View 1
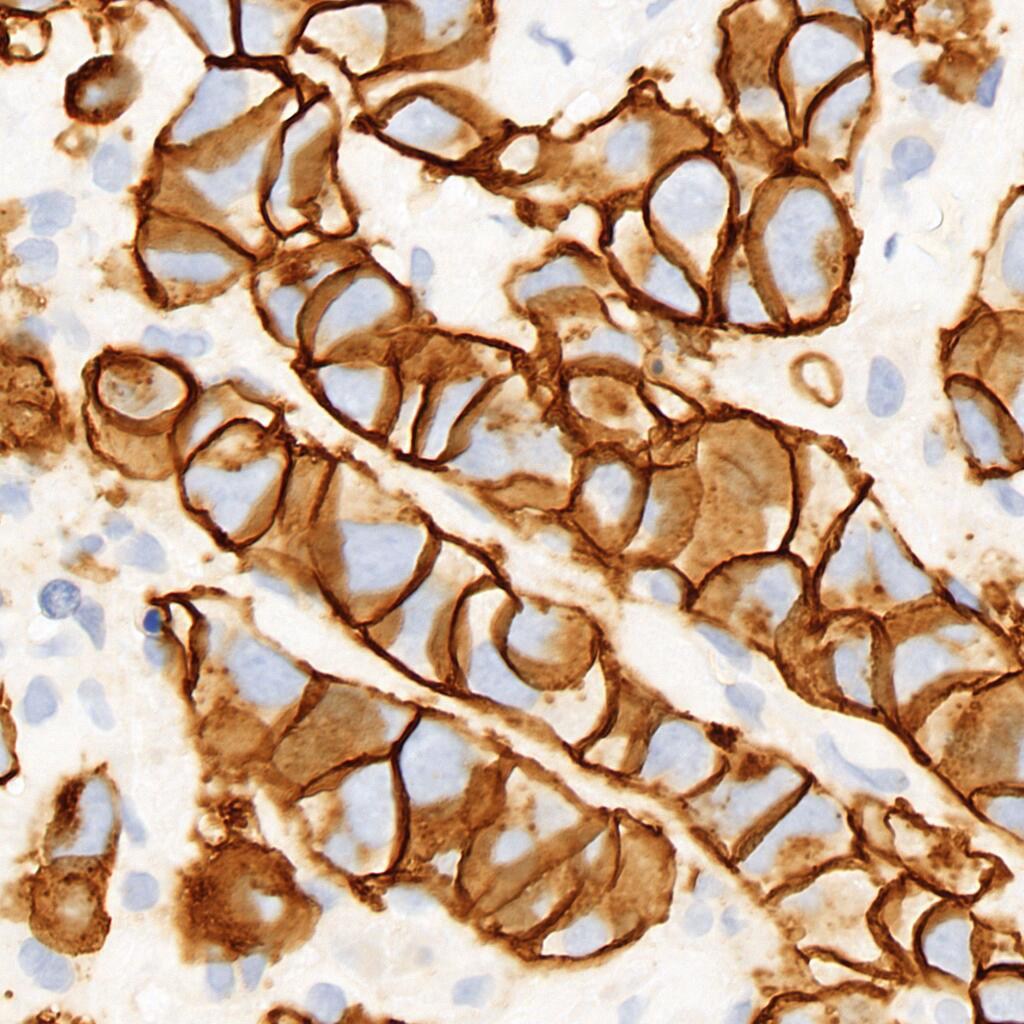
Breast carcinoma, HER2 immunostain.
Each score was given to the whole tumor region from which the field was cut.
IHC score of the tumor region: 3+
Interpretation: positive
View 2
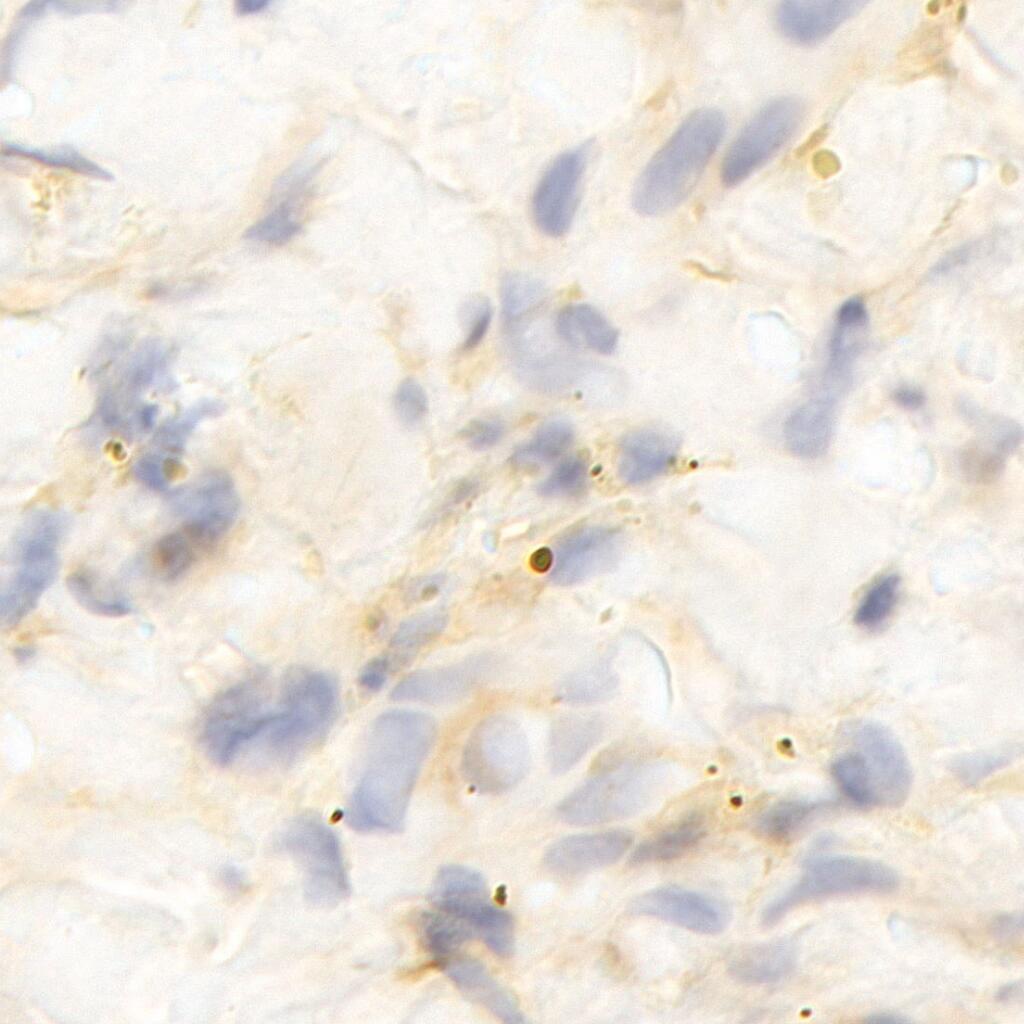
IHC score of the tumor region: 1+
Interpretation: negative
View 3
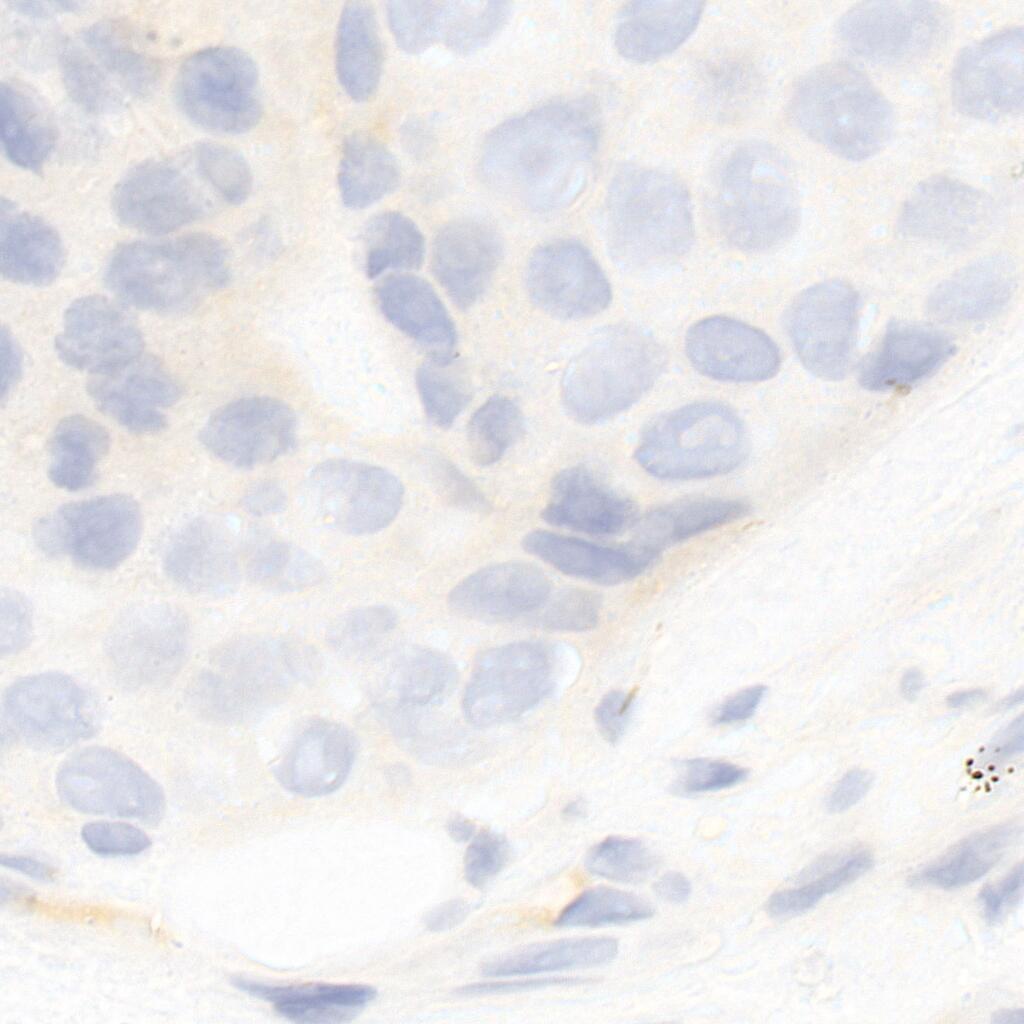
IHC score of the tumor region: 0
Interpretation: negative